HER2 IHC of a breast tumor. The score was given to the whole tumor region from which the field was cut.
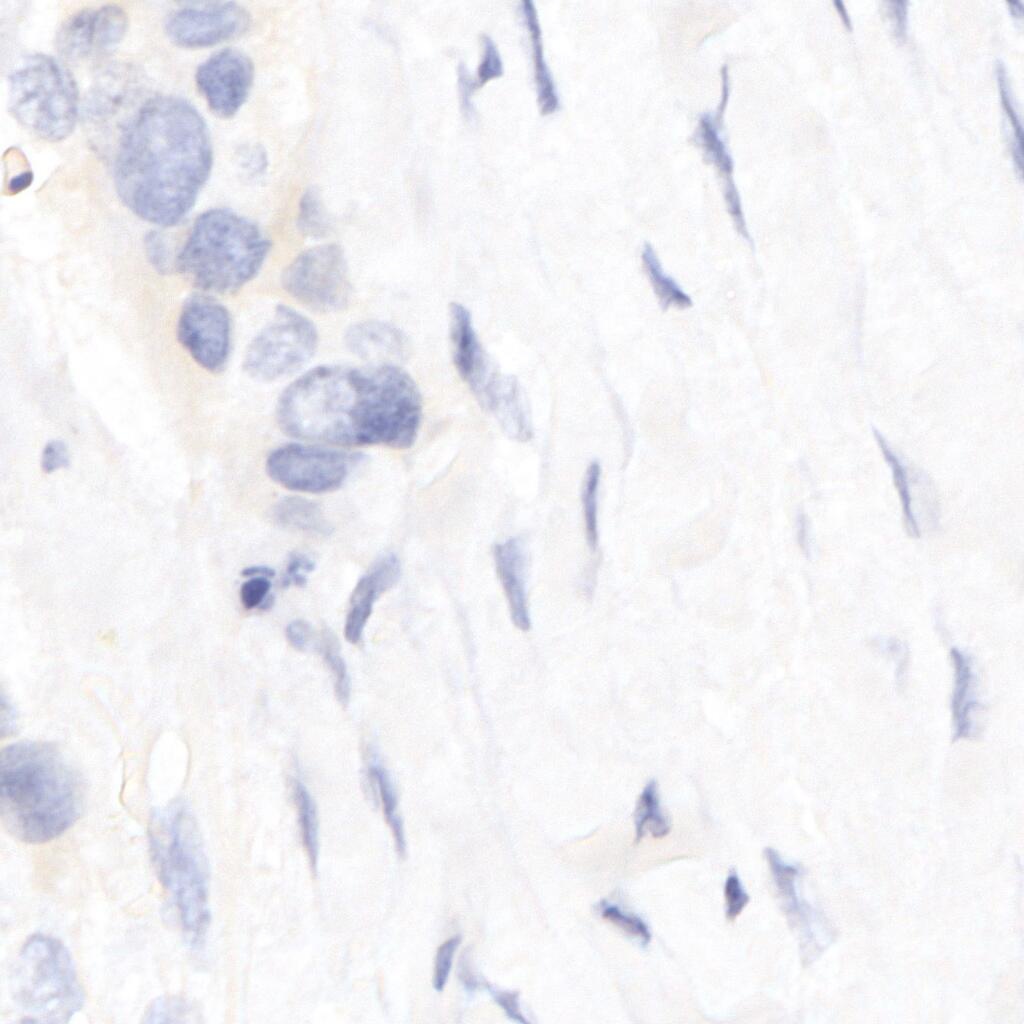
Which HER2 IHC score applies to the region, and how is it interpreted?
IHC score of the tumor region: 0 (negative). A patient's HER2 score is read over the whole tumor, not one field.